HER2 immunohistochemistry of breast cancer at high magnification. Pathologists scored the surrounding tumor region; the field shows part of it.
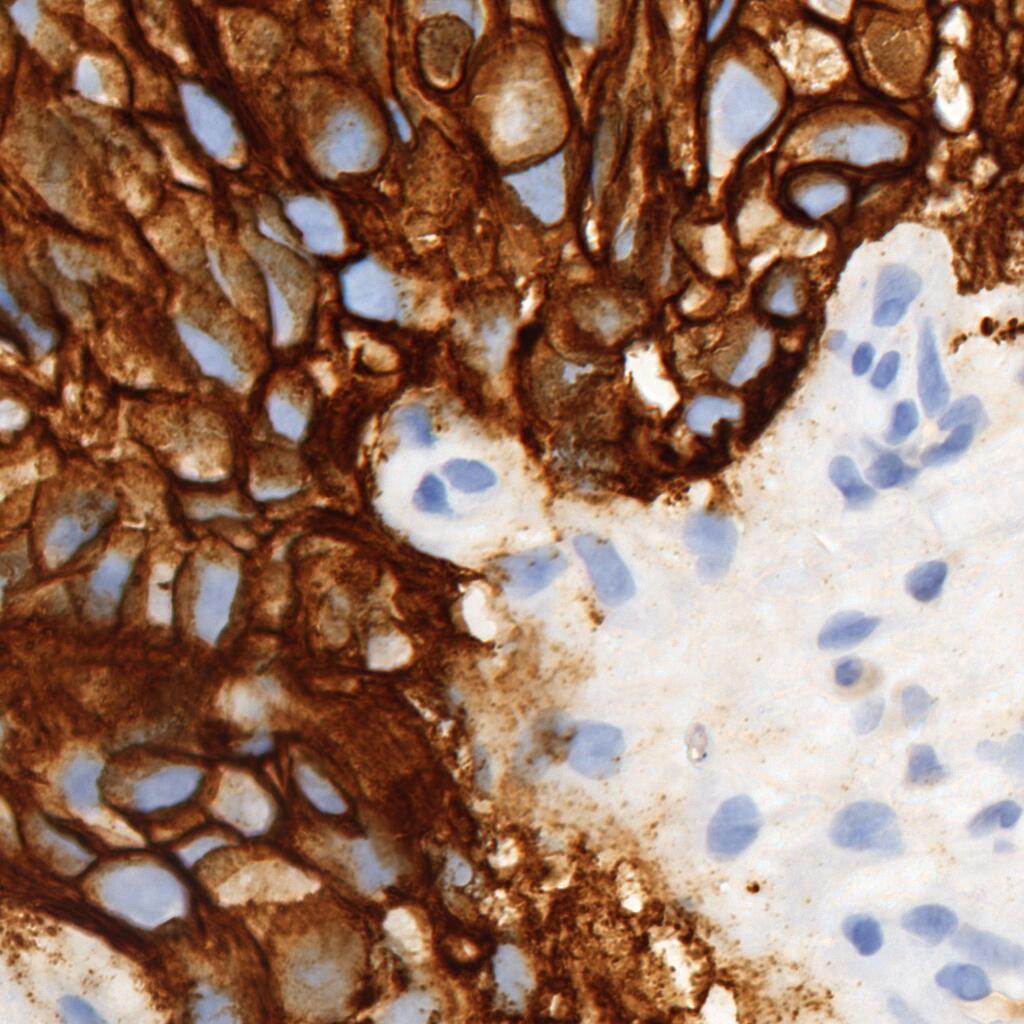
IHC score of the tumor region: 3+
Interpretation: positive